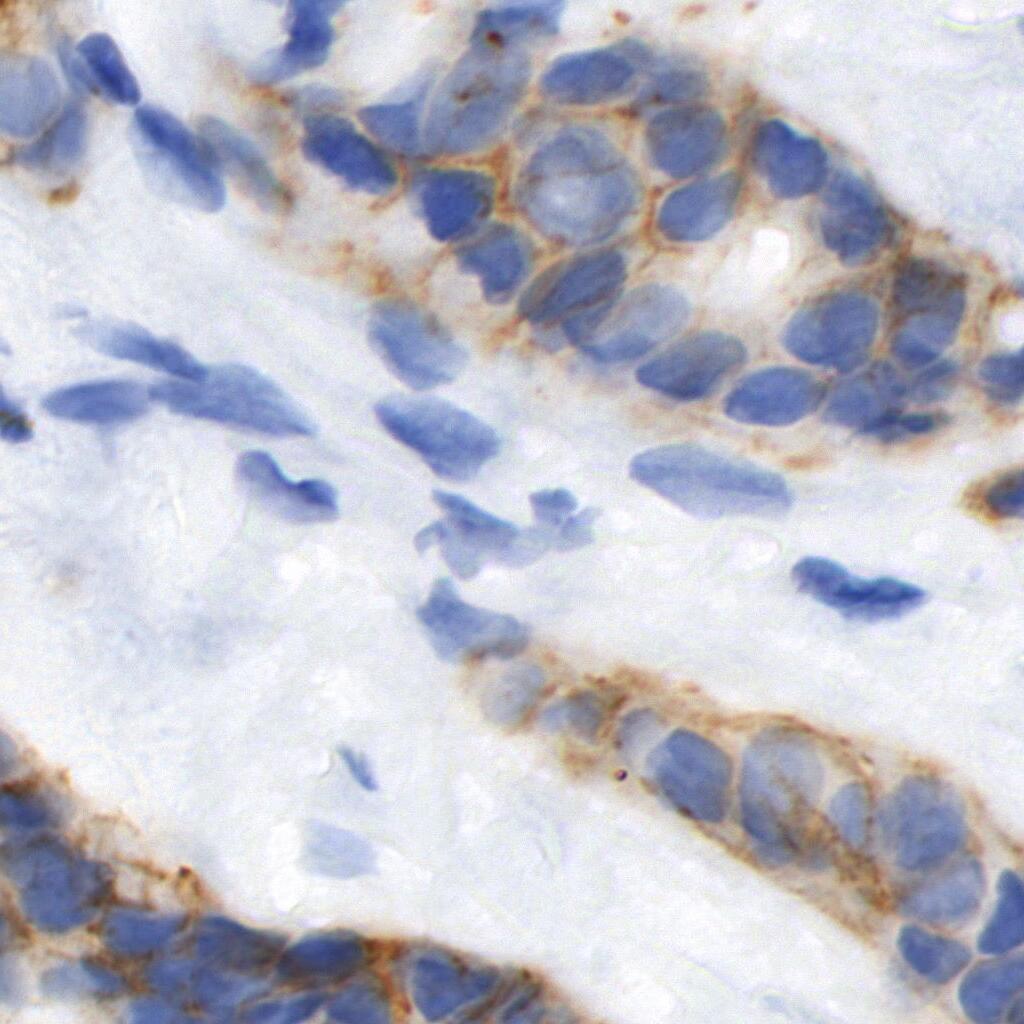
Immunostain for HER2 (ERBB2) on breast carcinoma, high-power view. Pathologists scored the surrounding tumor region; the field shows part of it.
HER2 score of the region: 1+
Interpretation: negative